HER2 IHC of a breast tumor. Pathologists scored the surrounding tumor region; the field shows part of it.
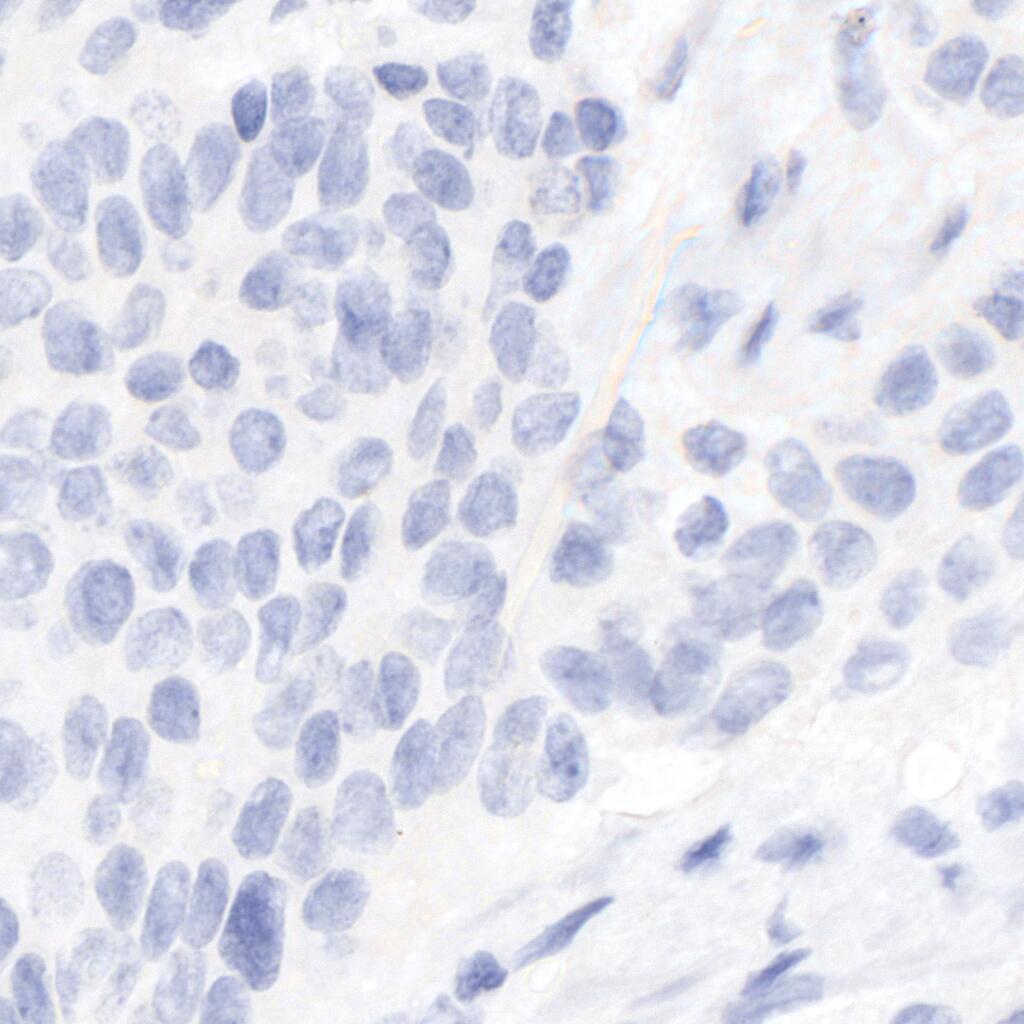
IHC score of the tumor region: 0
Interpretation: negative